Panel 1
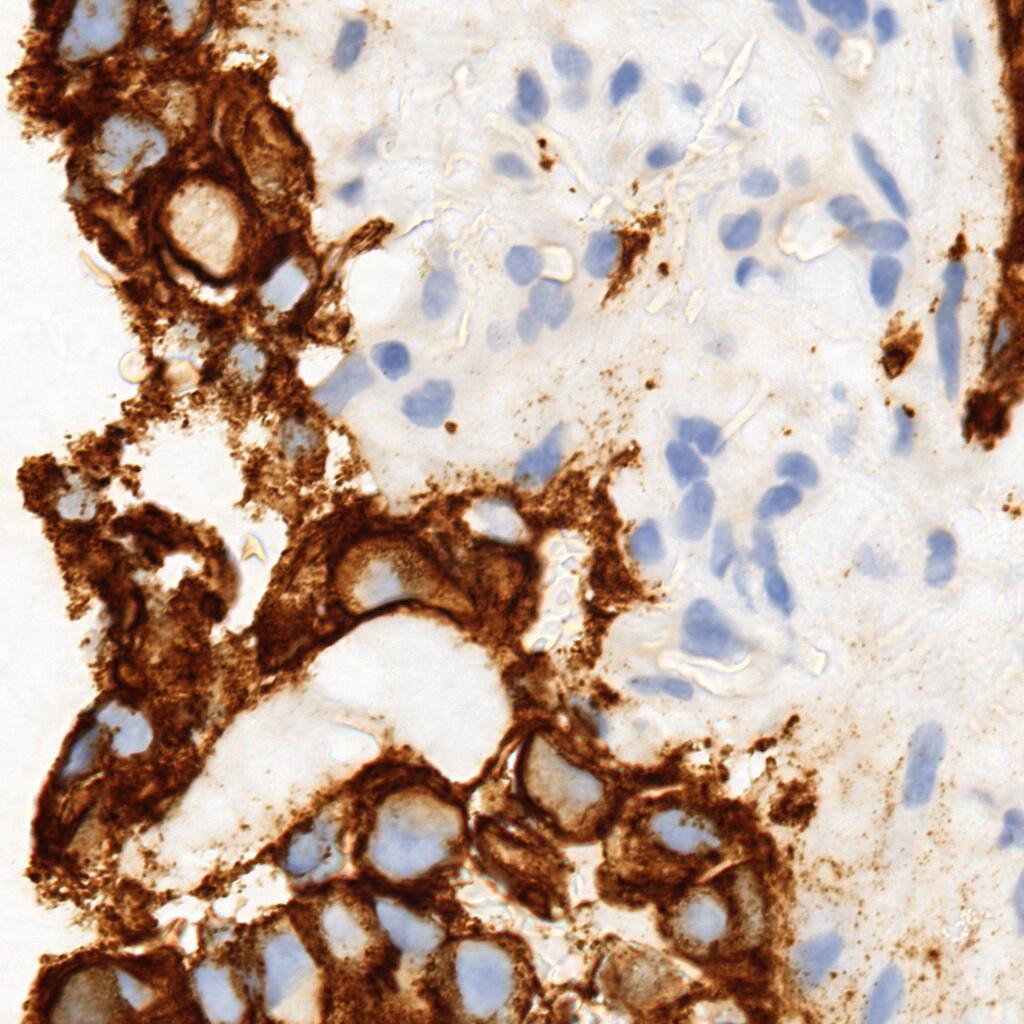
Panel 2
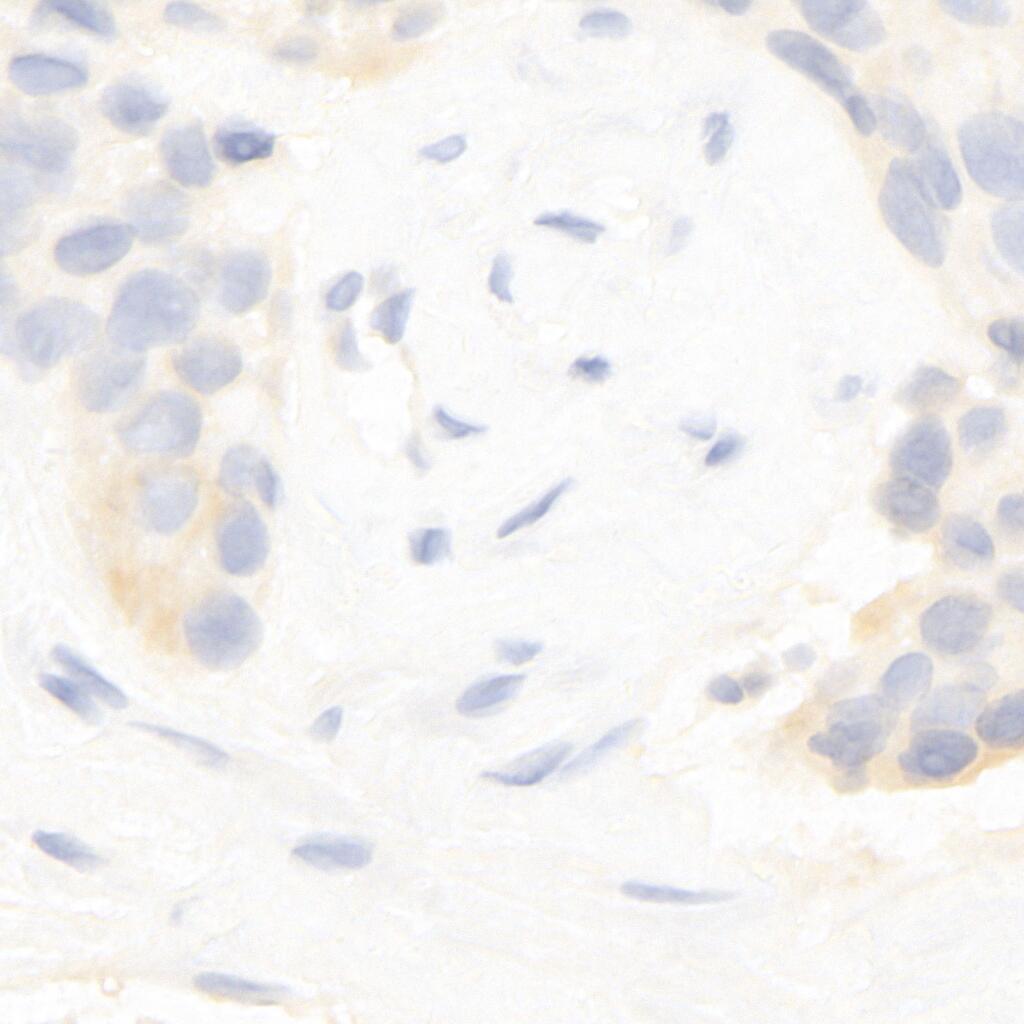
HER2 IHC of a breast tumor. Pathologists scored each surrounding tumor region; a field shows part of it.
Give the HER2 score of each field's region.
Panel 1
The region scores 3+, which is positive. A patient's HER2 score is read over the whole tumor, not one field.
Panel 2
The region scores 0, which is negative.